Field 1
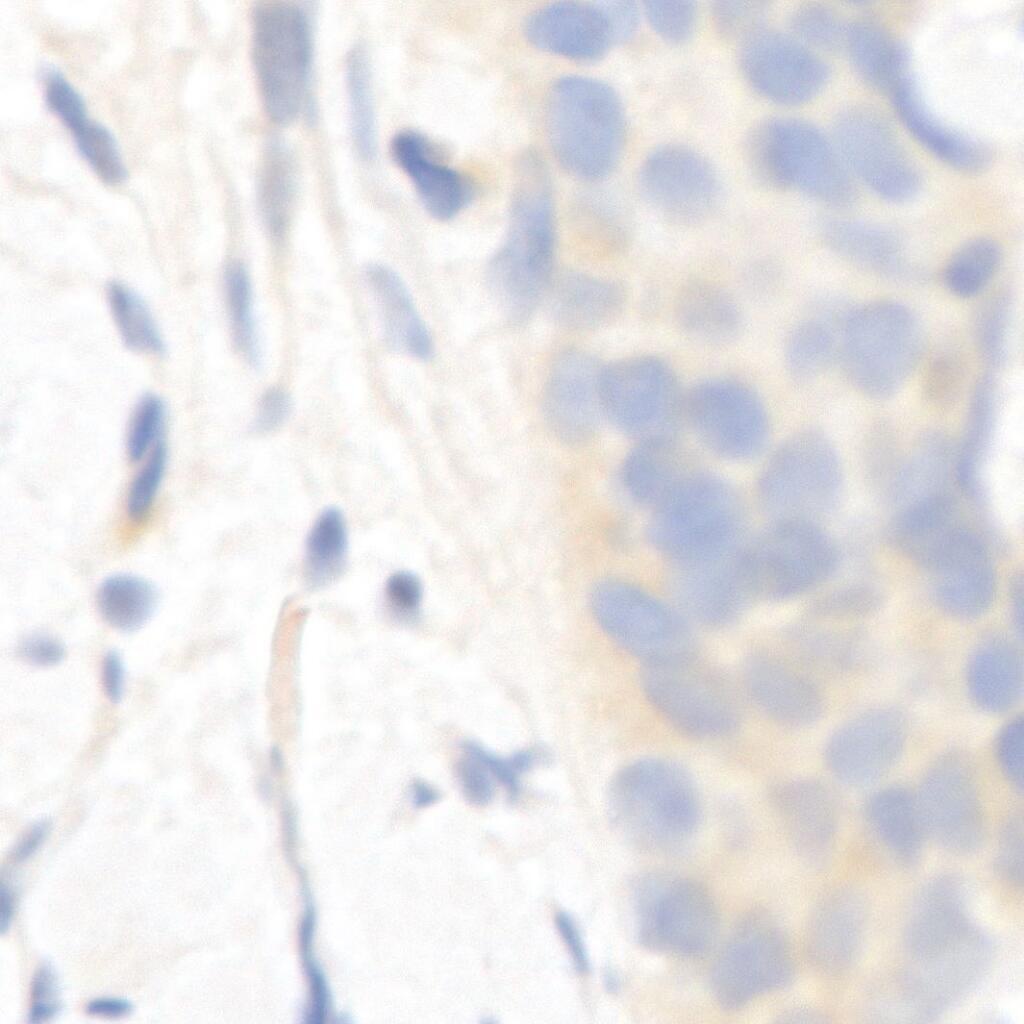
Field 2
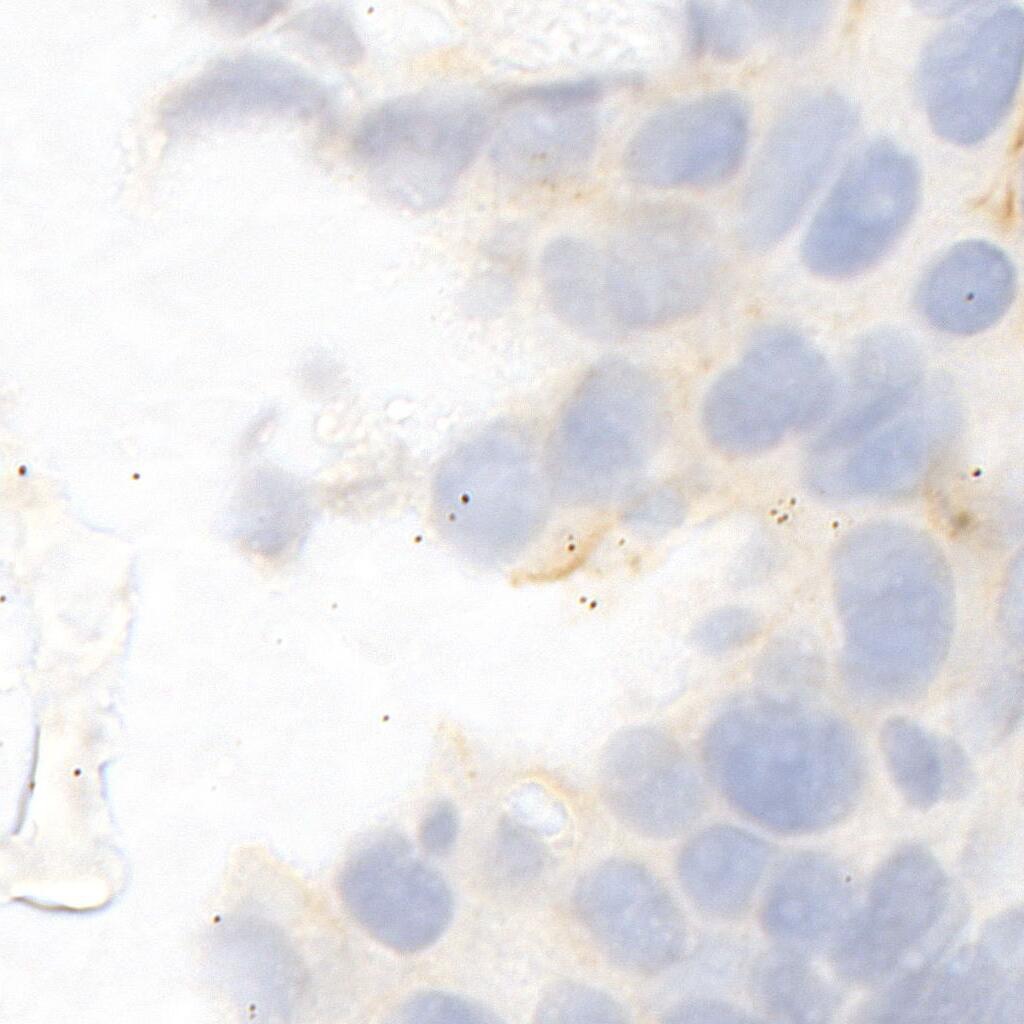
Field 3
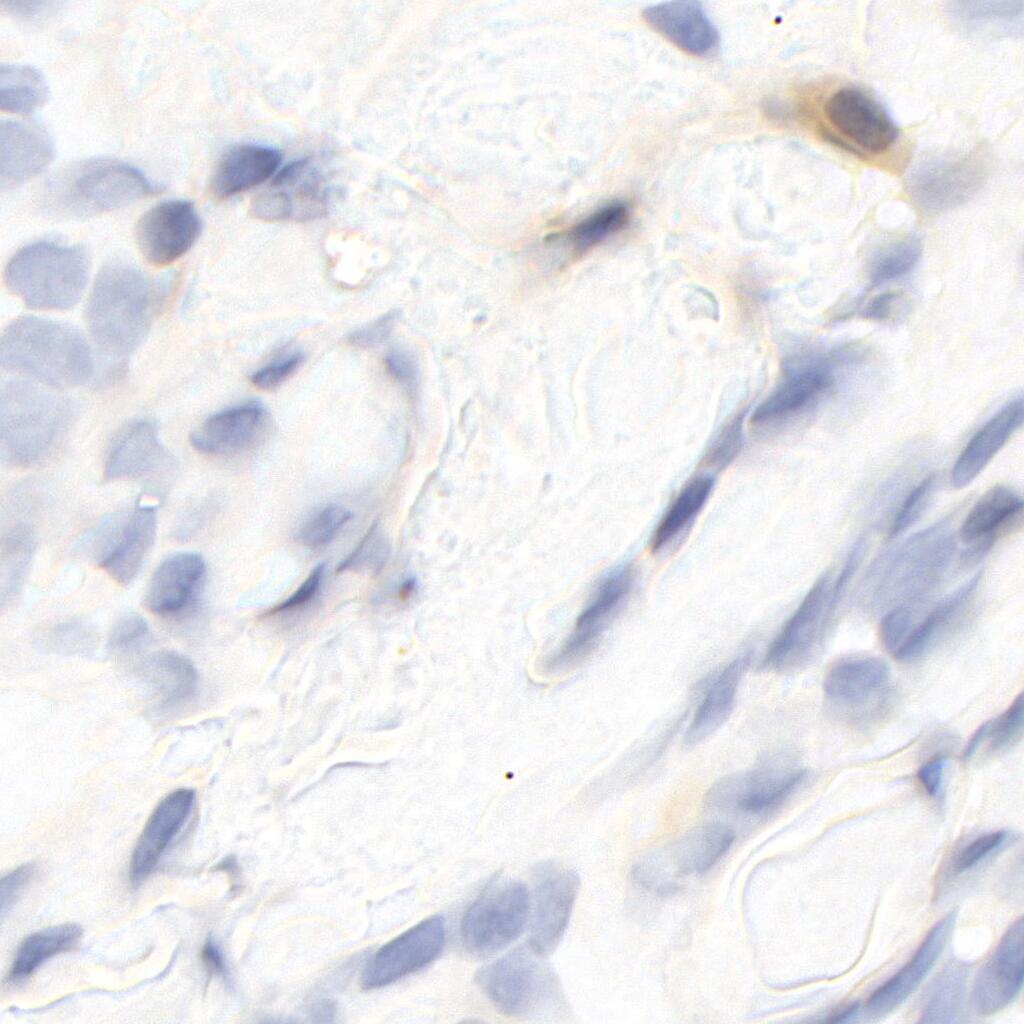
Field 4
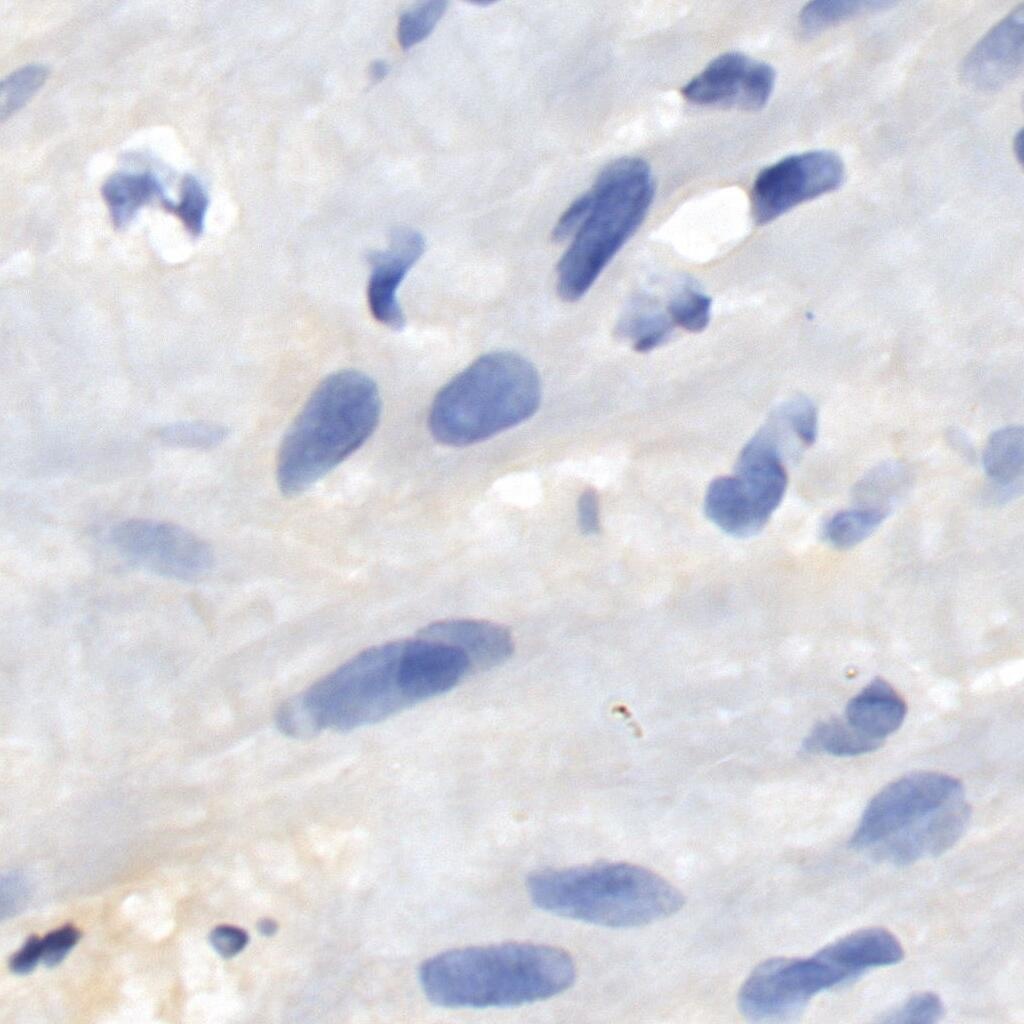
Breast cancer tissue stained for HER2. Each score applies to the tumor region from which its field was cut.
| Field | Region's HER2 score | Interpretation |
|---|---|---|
| 1 | 0 | negative |
| 2 | 0 | negative |
| 3 | 0 | negative |
| 4 | 0 | negative |